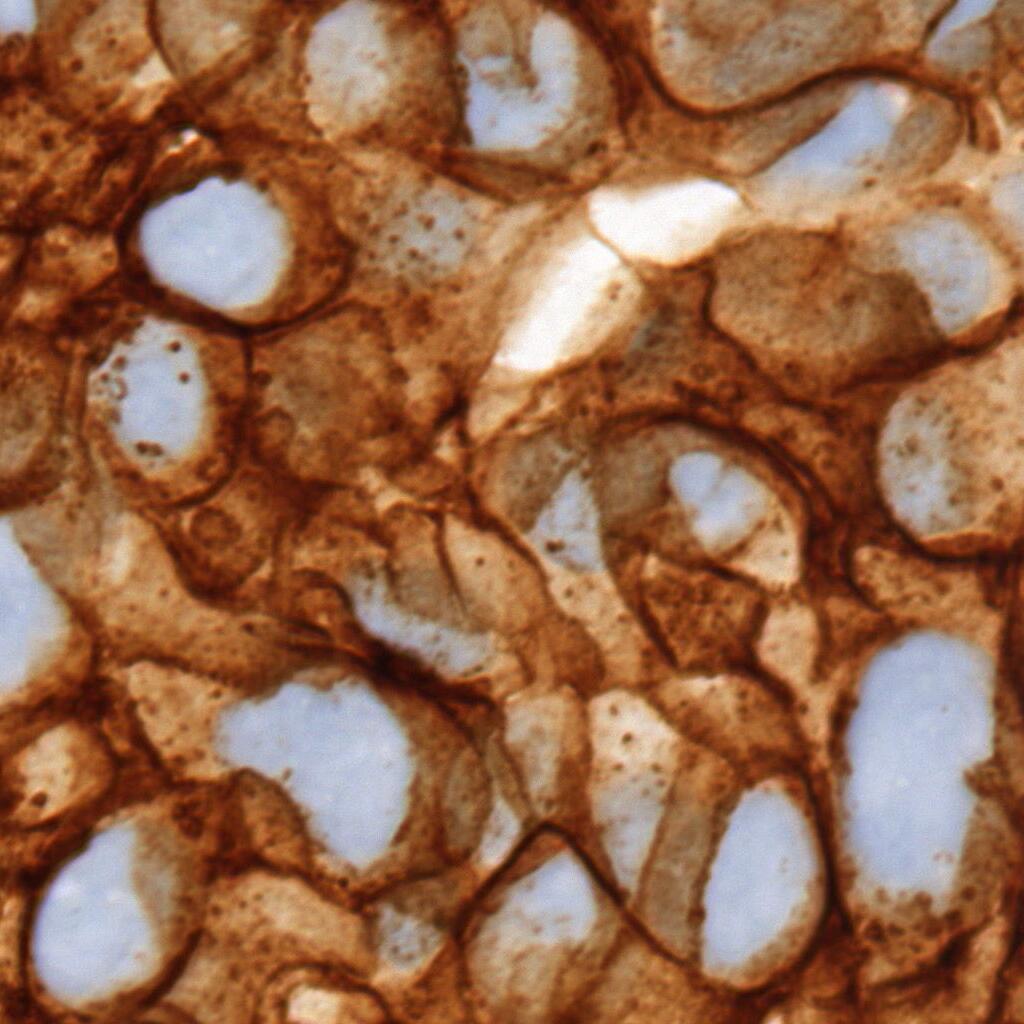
Breast carcinoma, HER2 immunostain.
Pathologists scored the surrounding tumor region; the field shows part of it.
The region scores 3+, a score defined as strong, complete circumferential membrane staining in more than 10% of tumor cells. The result is positive.